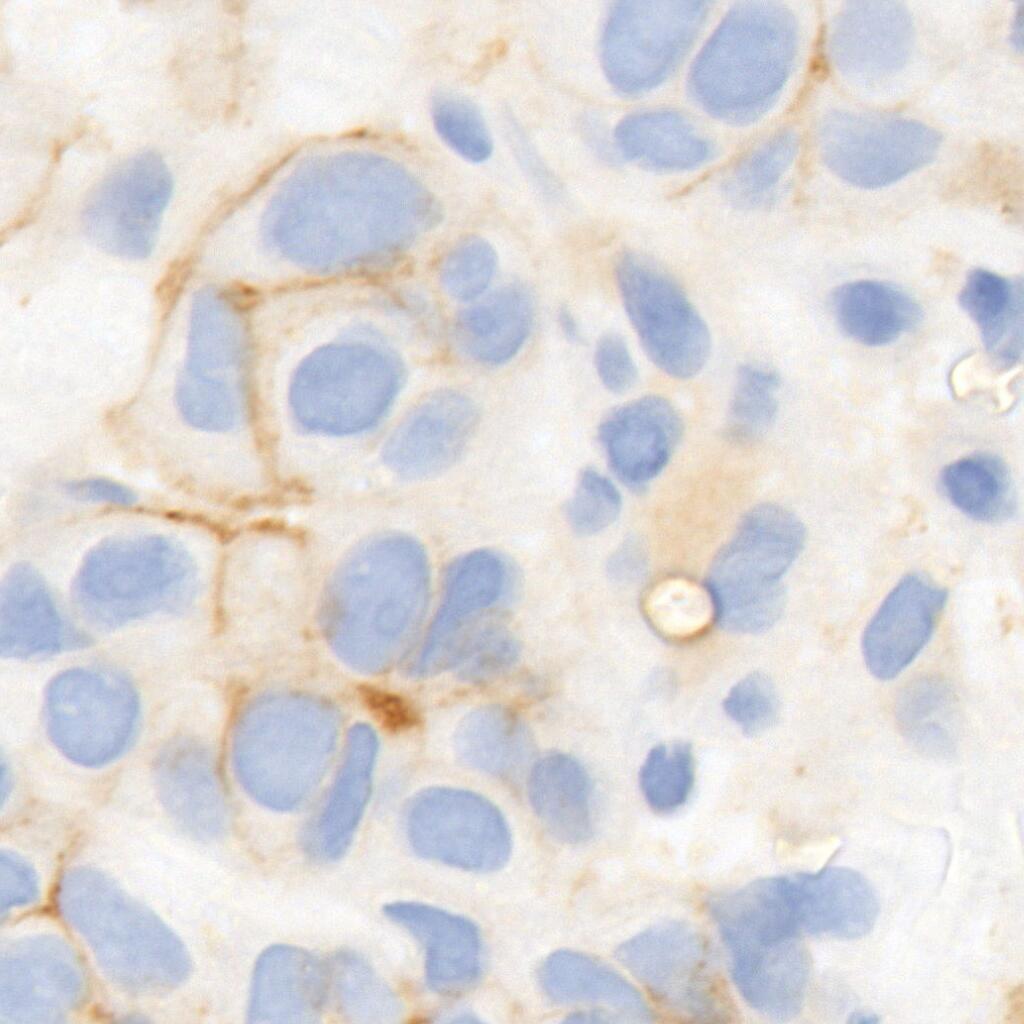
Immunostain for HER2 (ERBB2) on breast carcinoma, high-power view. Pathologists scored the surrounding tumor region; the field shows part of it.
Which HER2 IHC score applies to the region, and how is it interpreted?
IHC score of the tumor region: 1+ (negative).